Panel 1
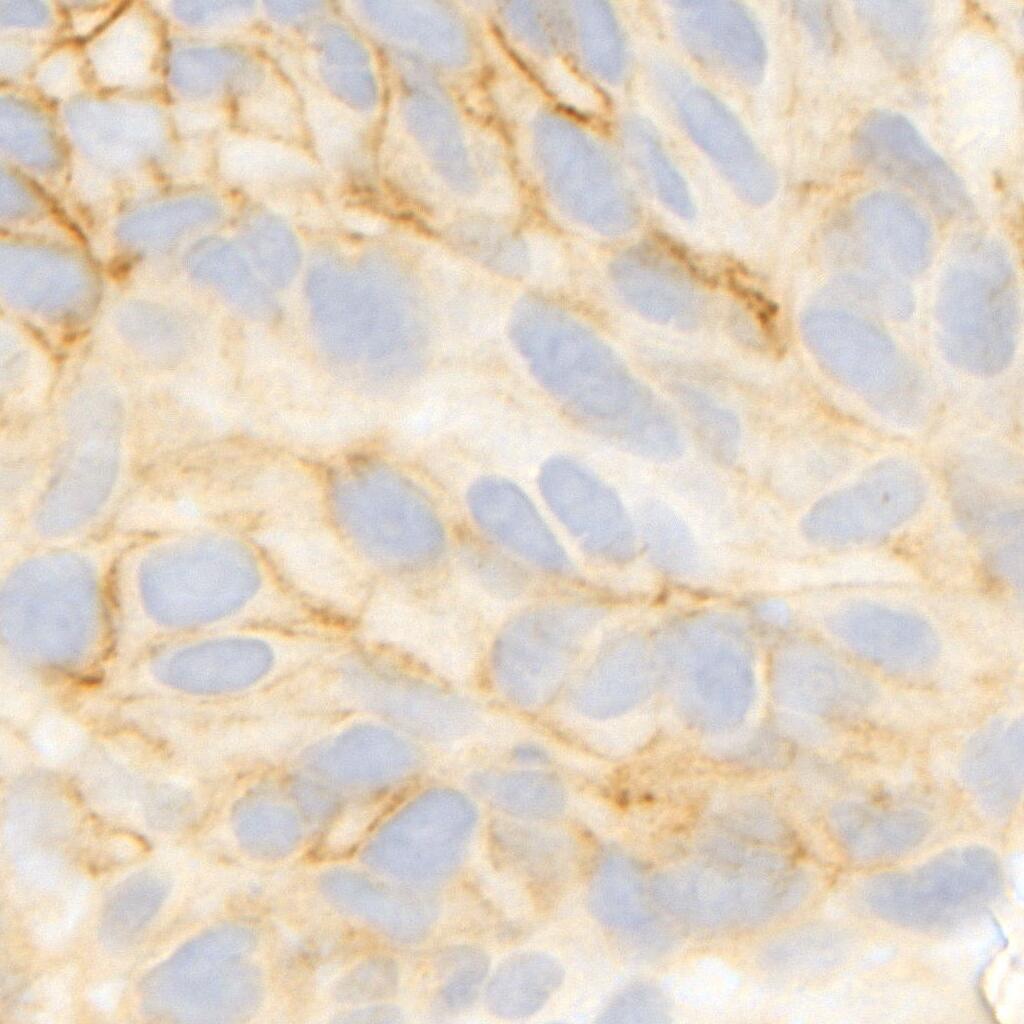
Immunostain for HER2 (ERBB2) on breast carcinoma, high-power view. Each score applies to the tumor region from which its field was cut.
The region scores 1+, which is negative.
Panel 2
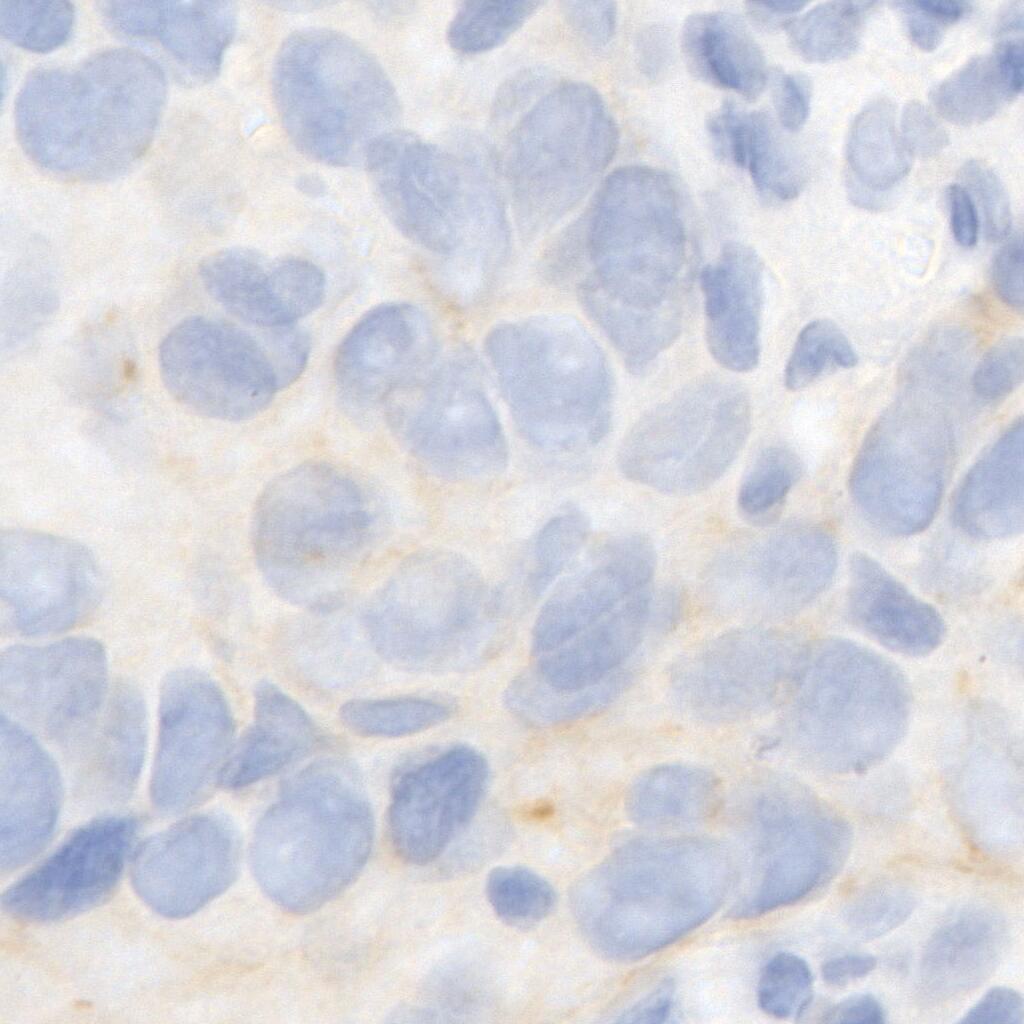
The region scores 0, which is negative.
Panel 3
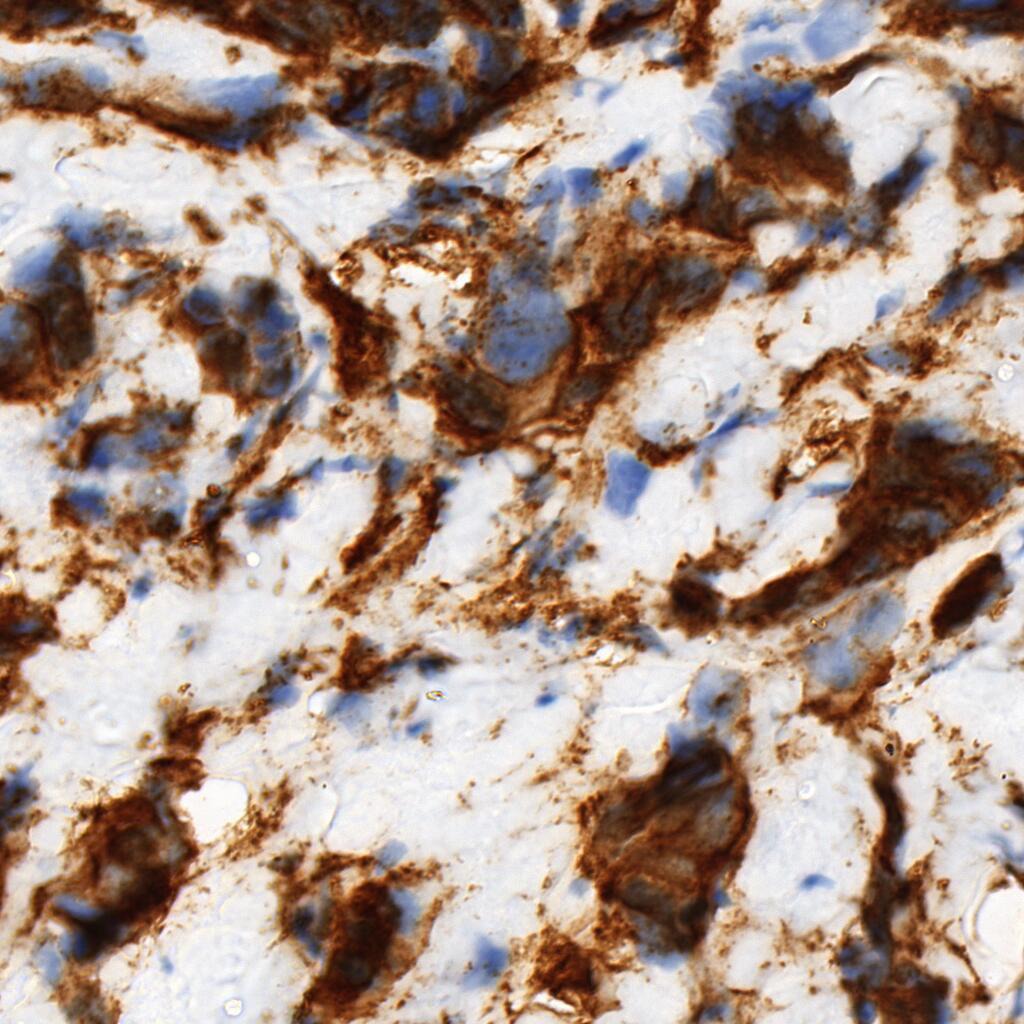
IHC score of the tumor region: 3+ (positive).
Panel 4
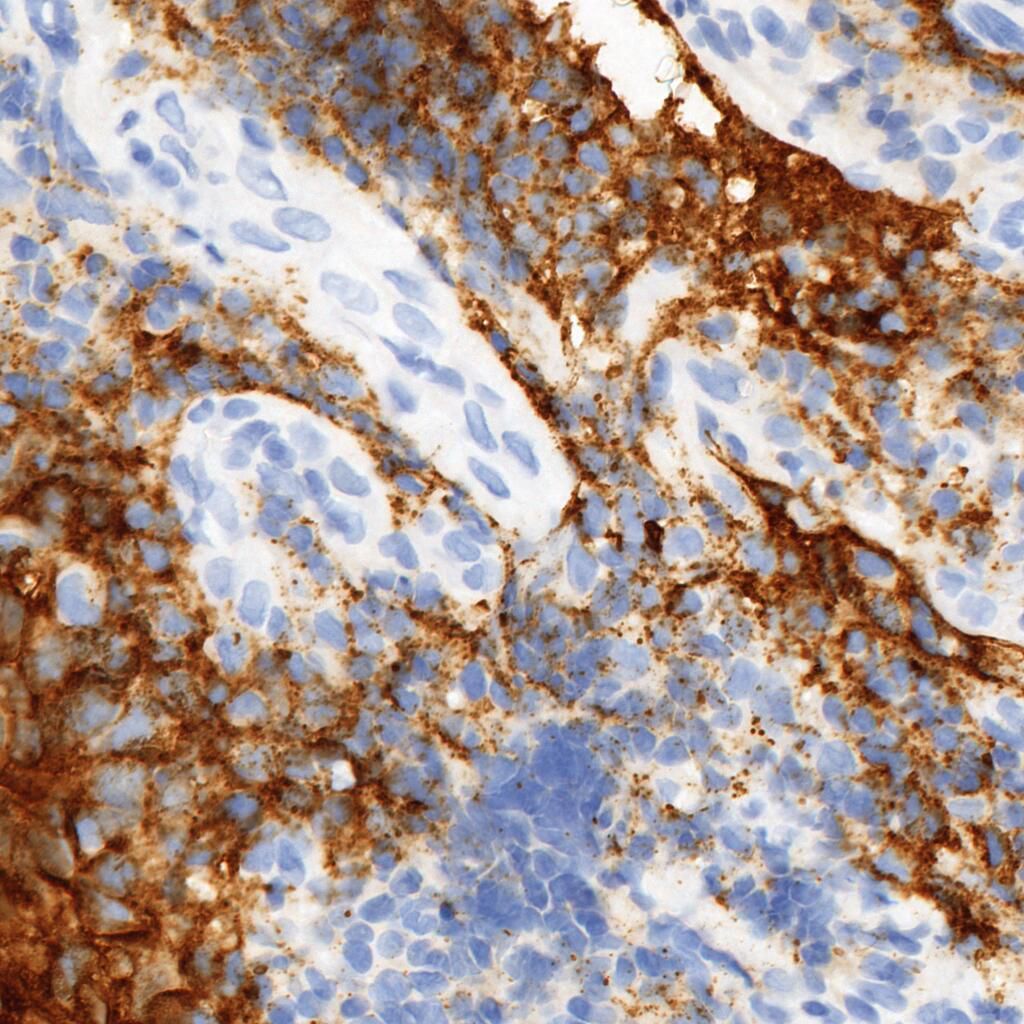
Region's HER2 IHC score: 3+, positive.